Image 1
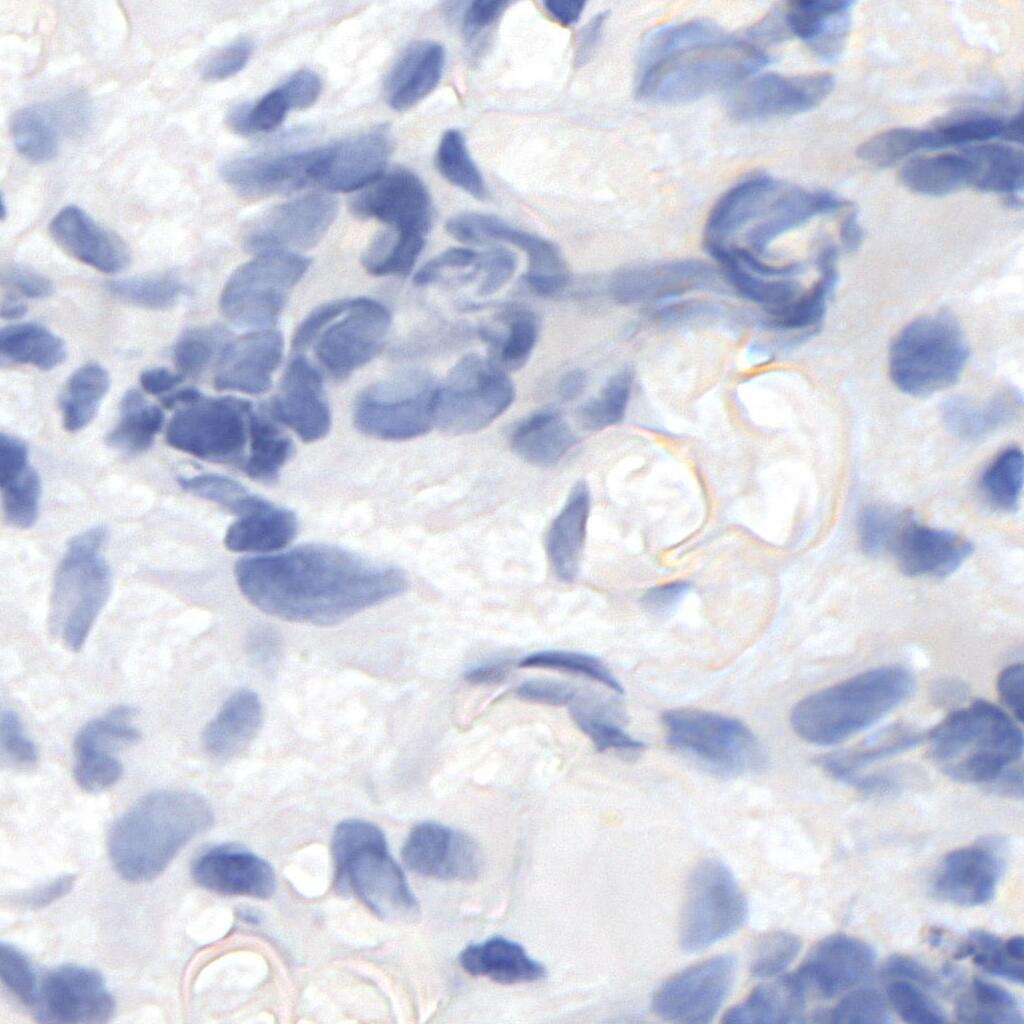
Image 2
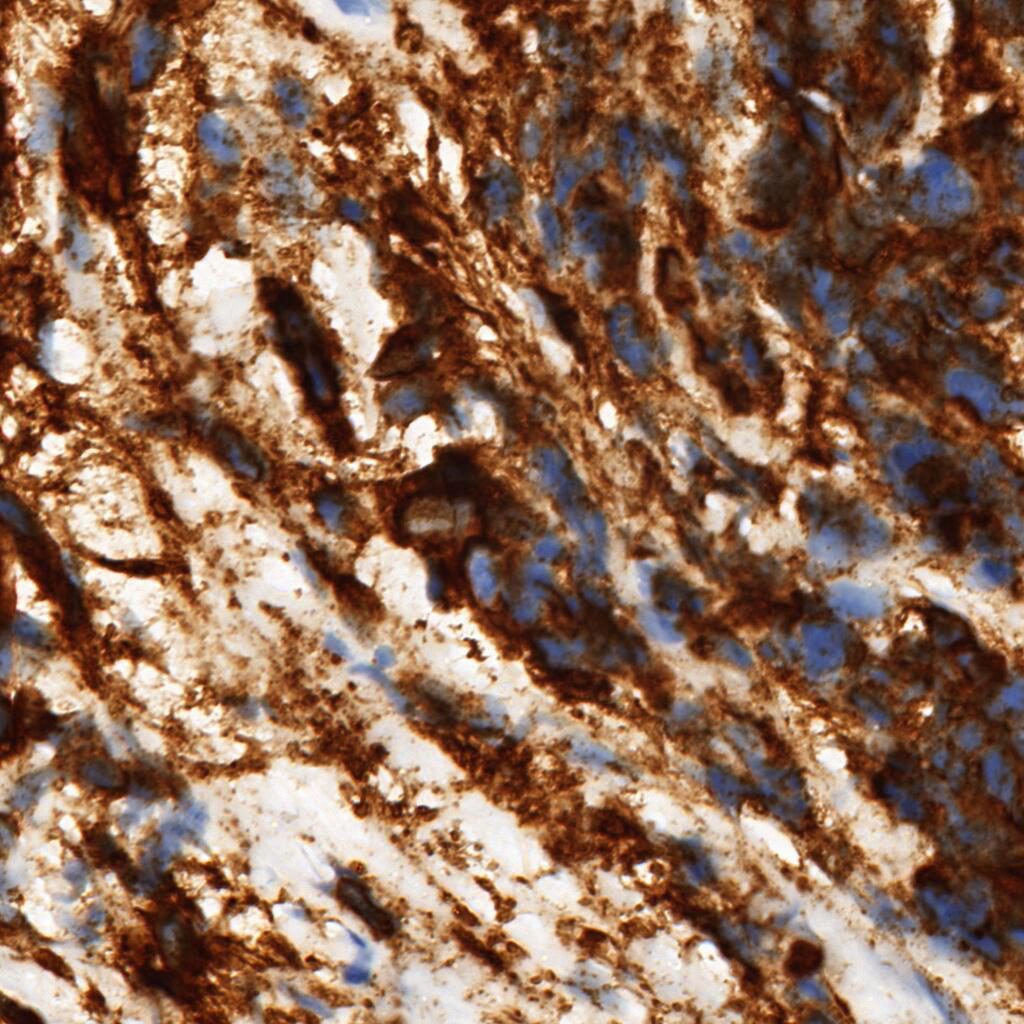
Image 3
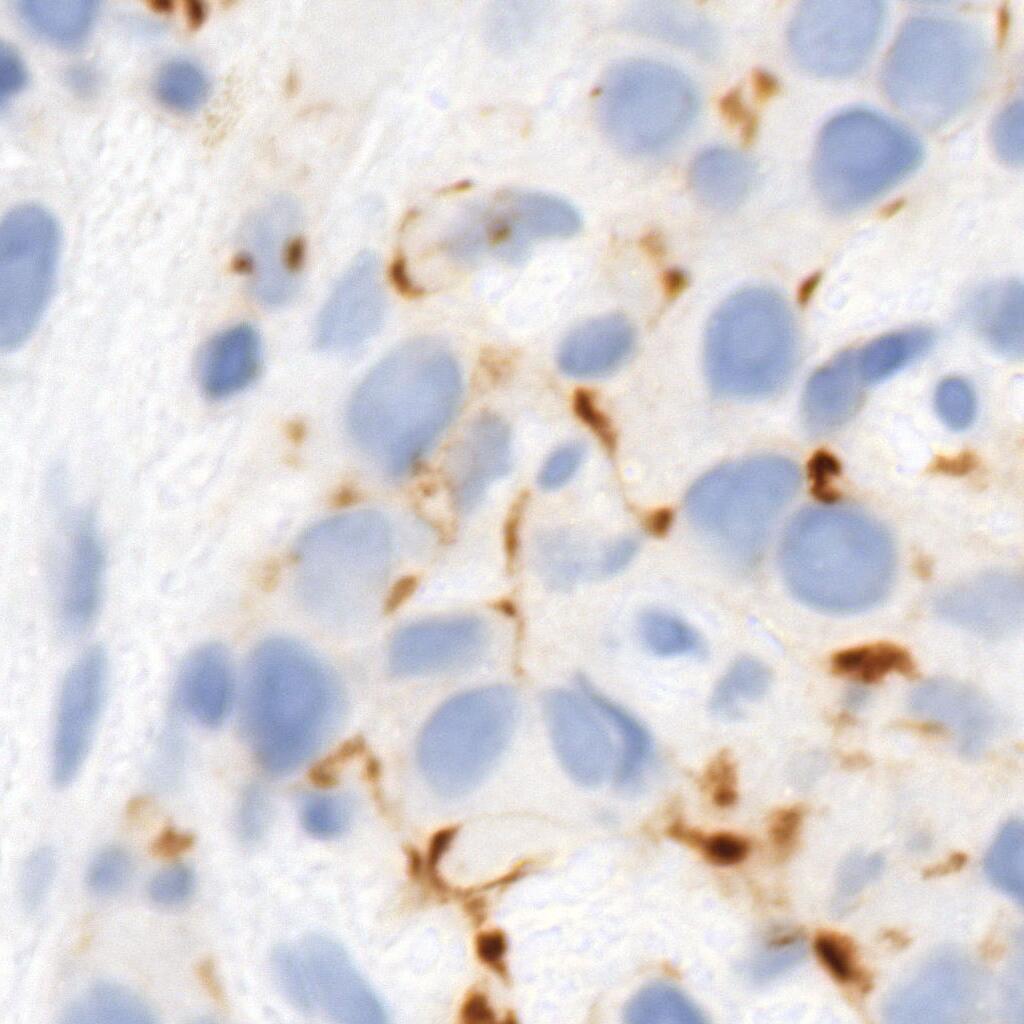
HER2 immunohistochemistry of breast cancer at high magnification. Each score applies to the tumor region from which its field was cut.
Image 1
{"region_her2_ihc_score": "0", "interpretation": "negative"}
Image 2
{"region_her2_ihc_score": "3+", "interpretation": "positive"}
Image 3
{"region_her2_score": "1+", "interpretation": "negative"}